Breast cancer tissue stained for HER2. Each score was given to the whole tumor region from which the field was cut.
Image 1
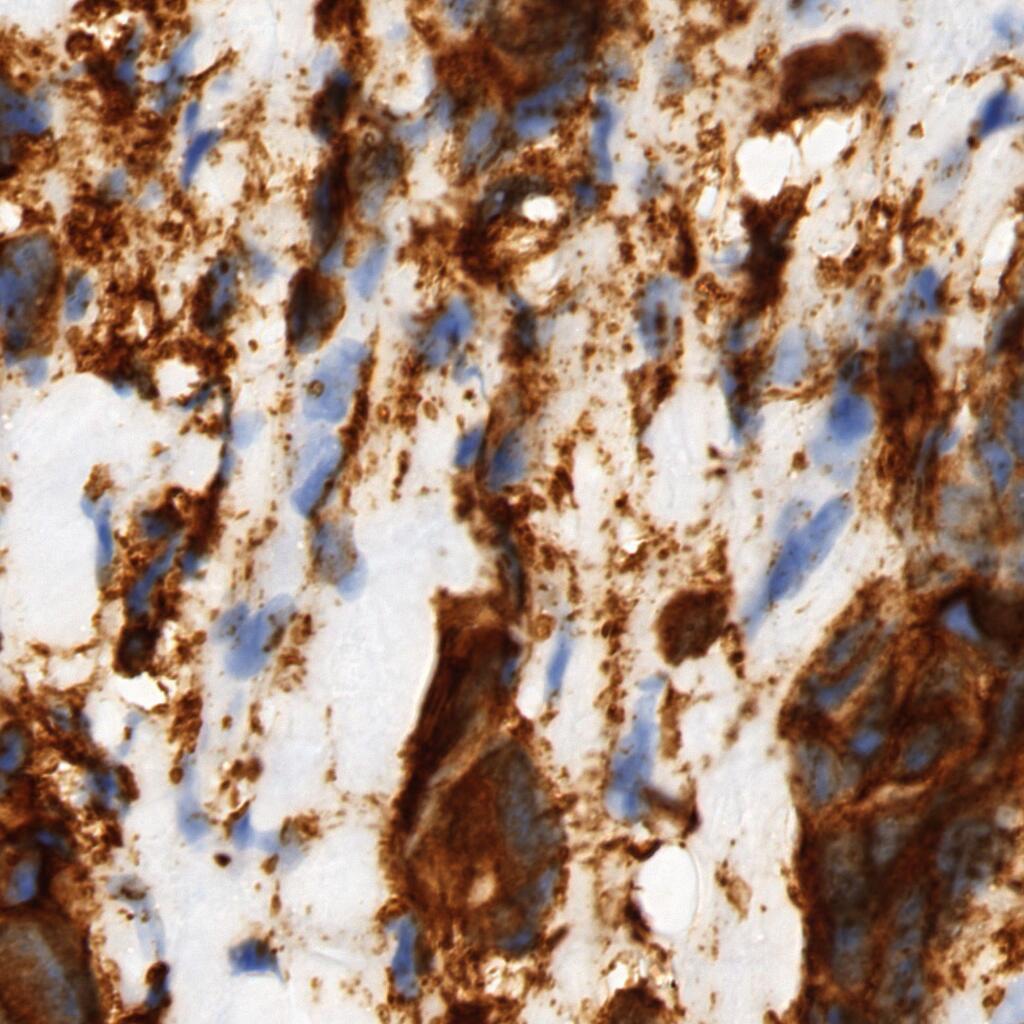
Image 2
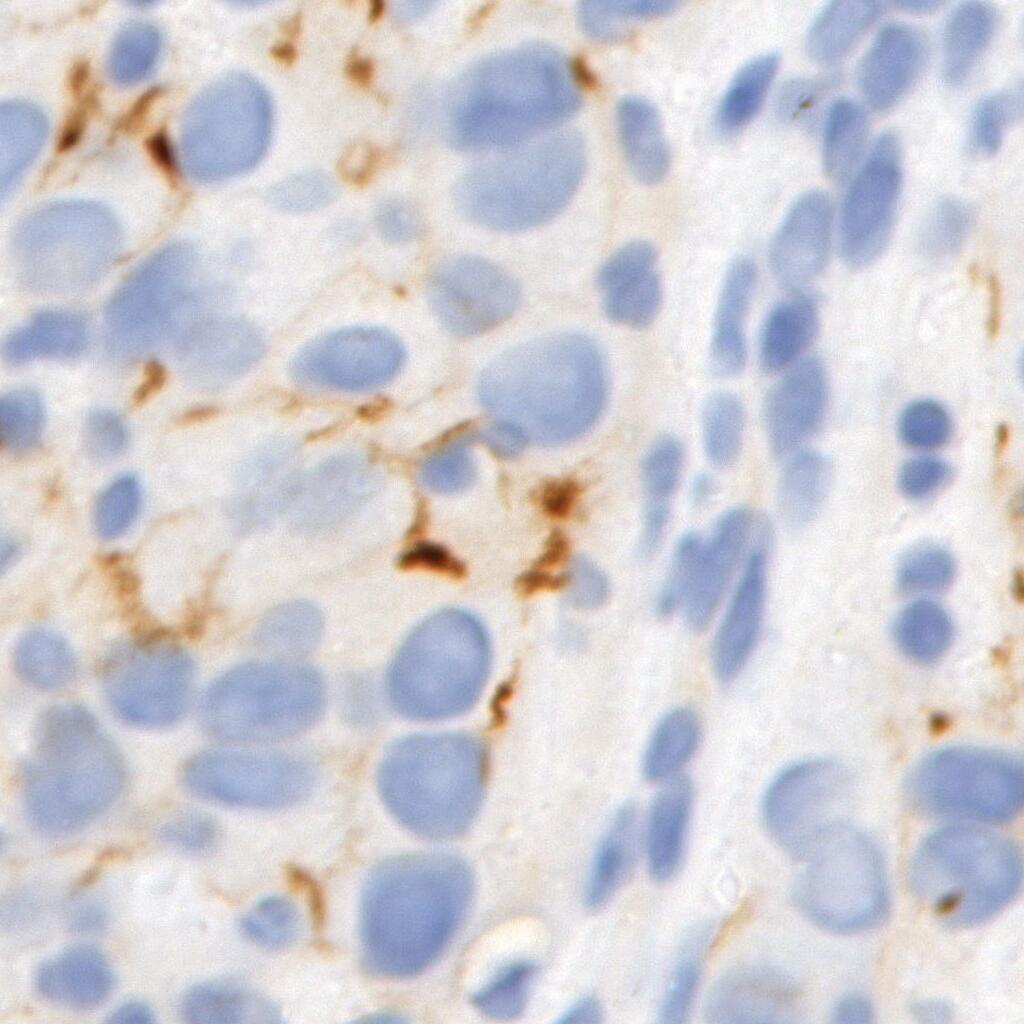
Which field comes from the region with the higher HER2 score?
The region of Image 1 (3+) scores higher than the region of Image 2 (1+).
Image 1: positive.
Image 2: negative.